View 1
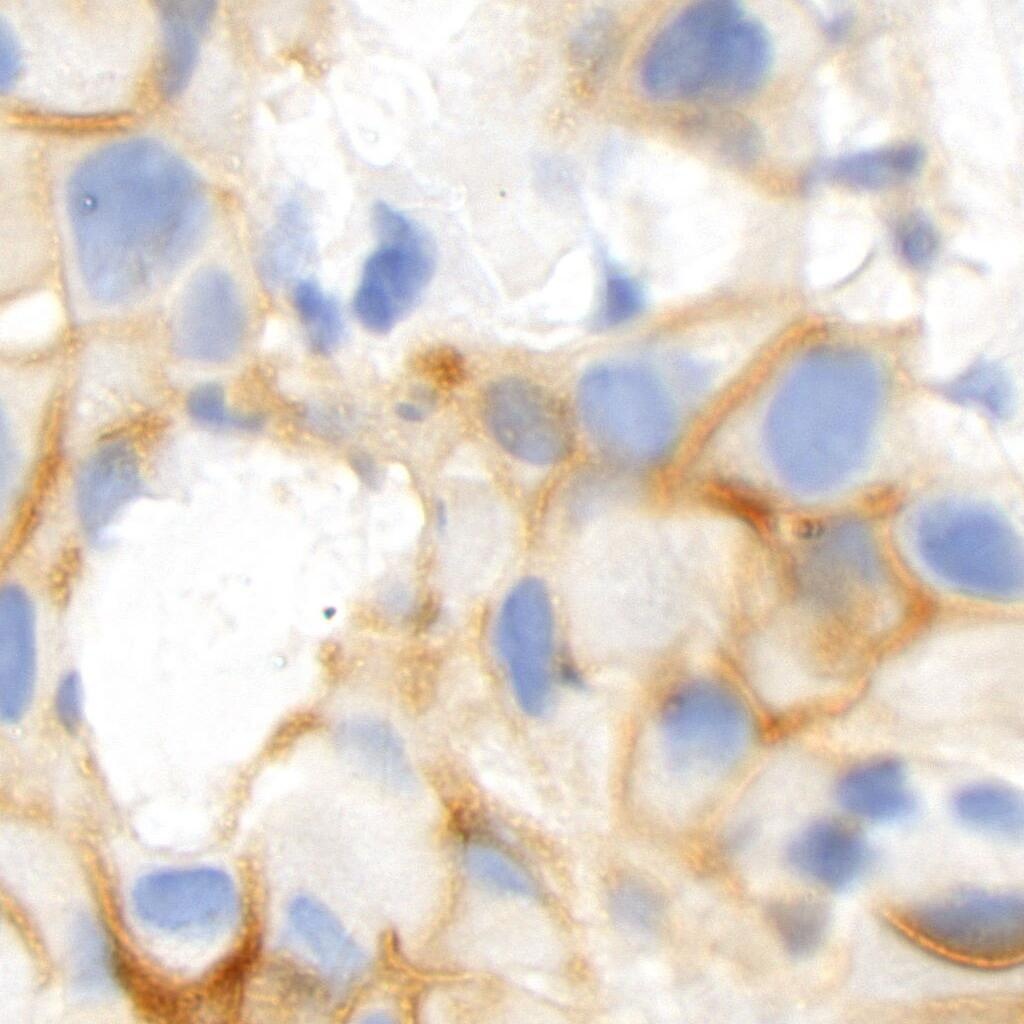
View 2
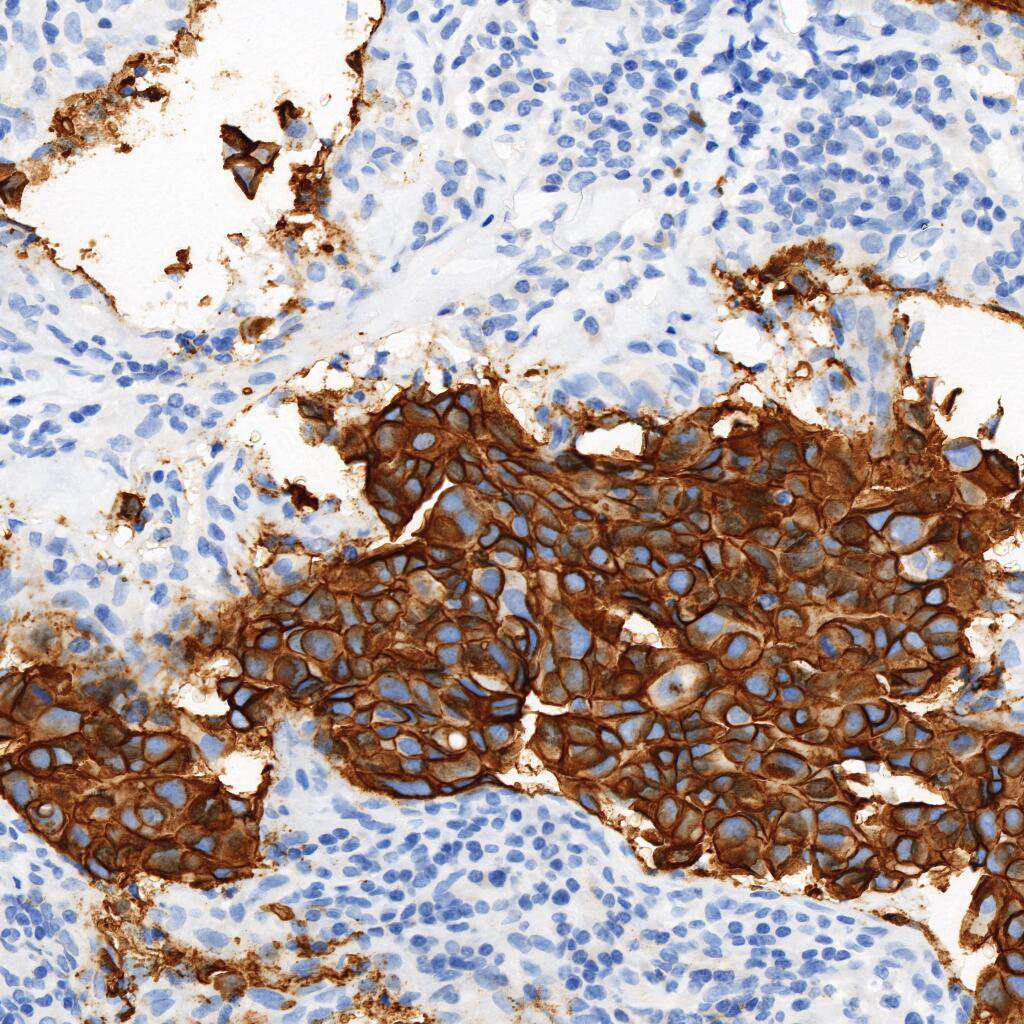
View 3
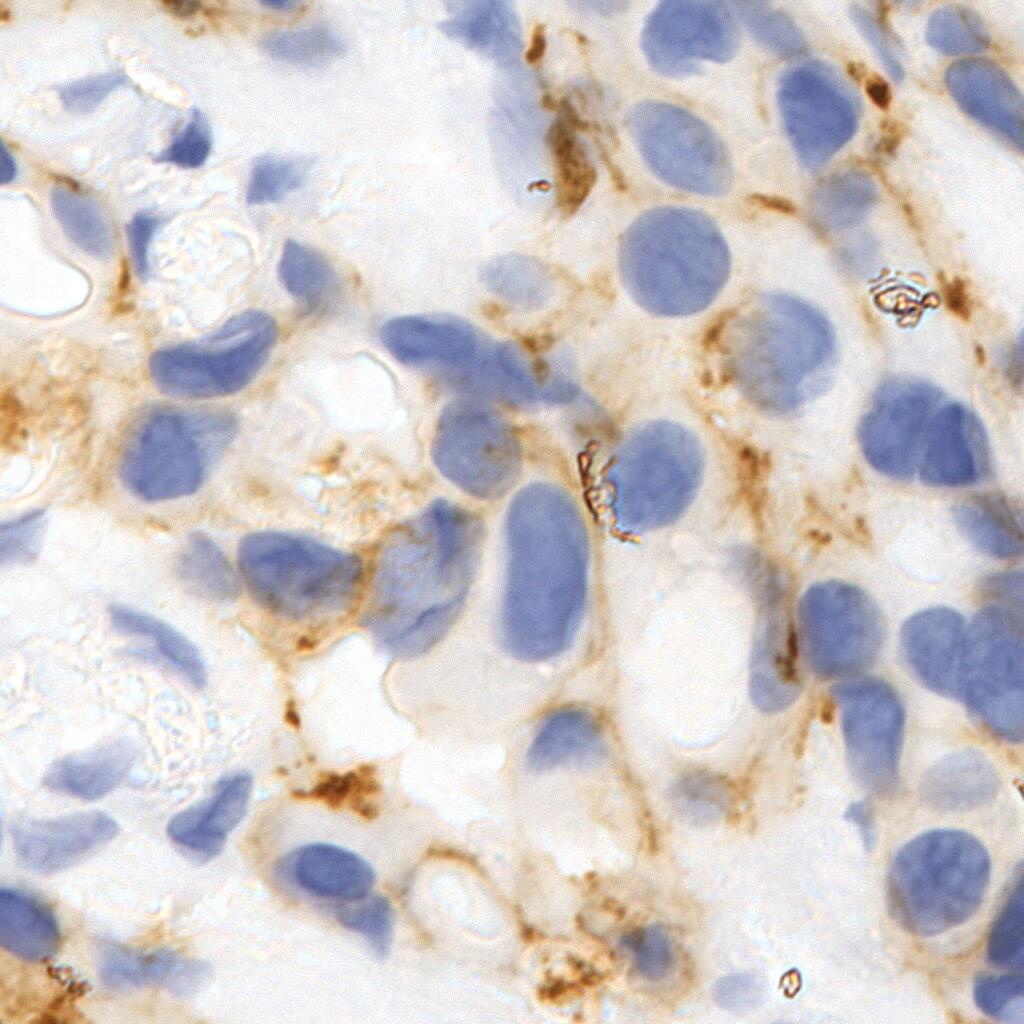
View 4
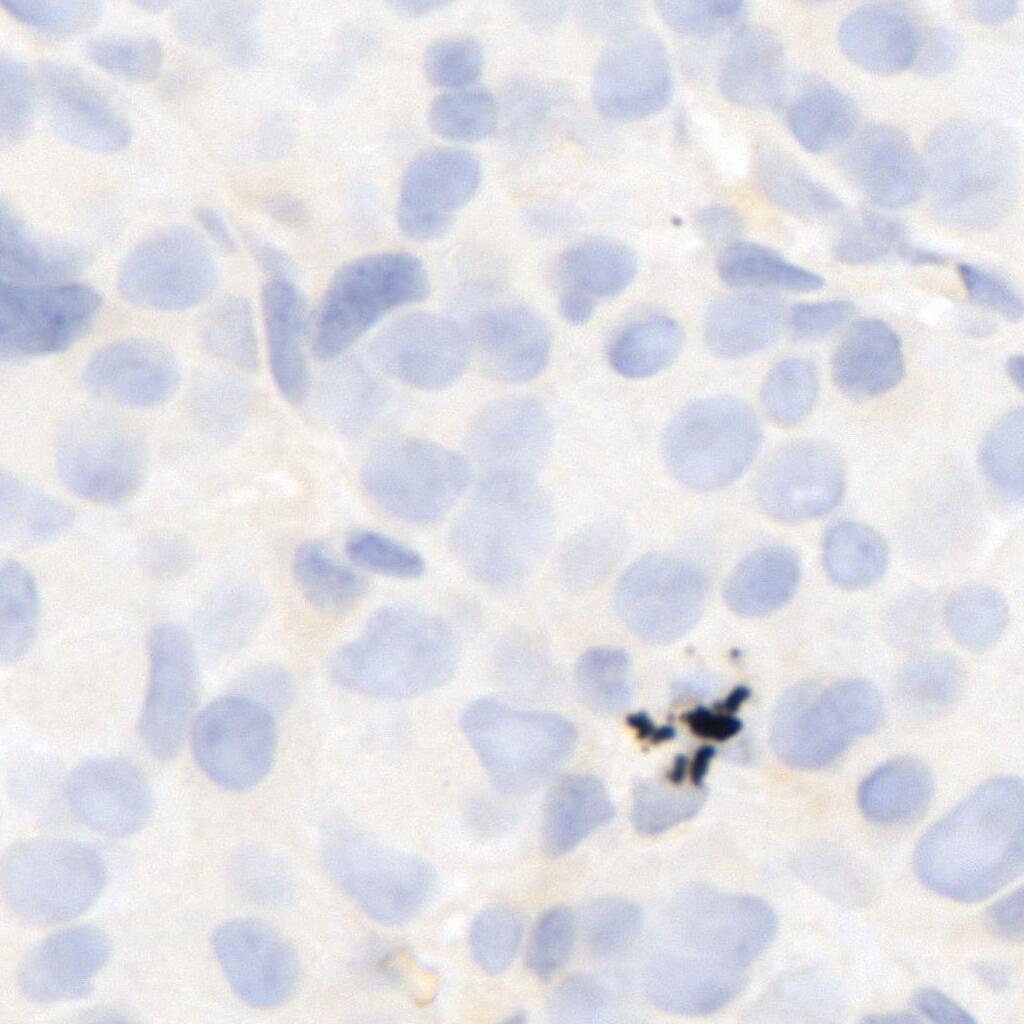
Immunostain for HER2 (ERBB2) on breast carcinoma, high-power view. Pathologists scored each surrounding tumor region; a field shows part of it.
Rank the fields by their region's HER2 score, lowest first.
View 4 (0), View 3 (1+), View 1 (2+), View 2 (3+).
View 1: equivocal.
View 2: positive.
View 3: negative.
View 4: negative.